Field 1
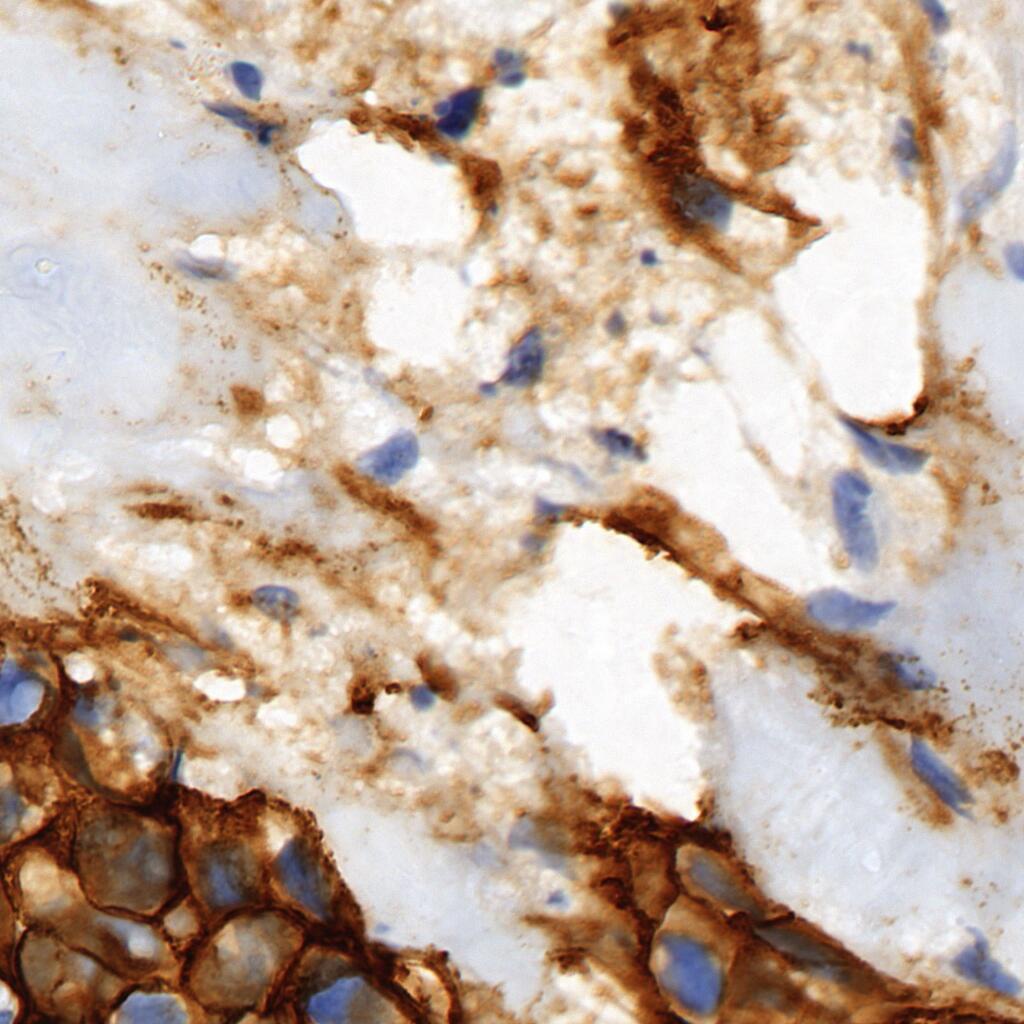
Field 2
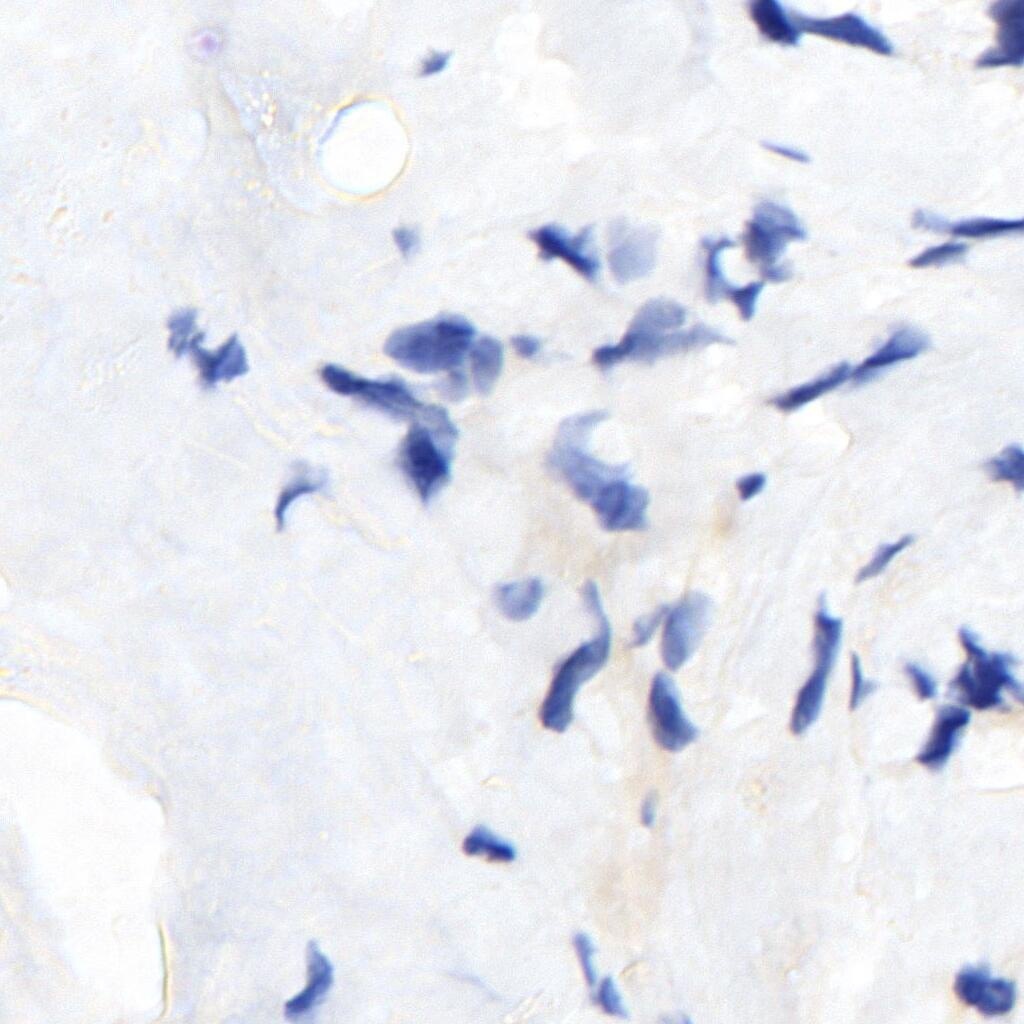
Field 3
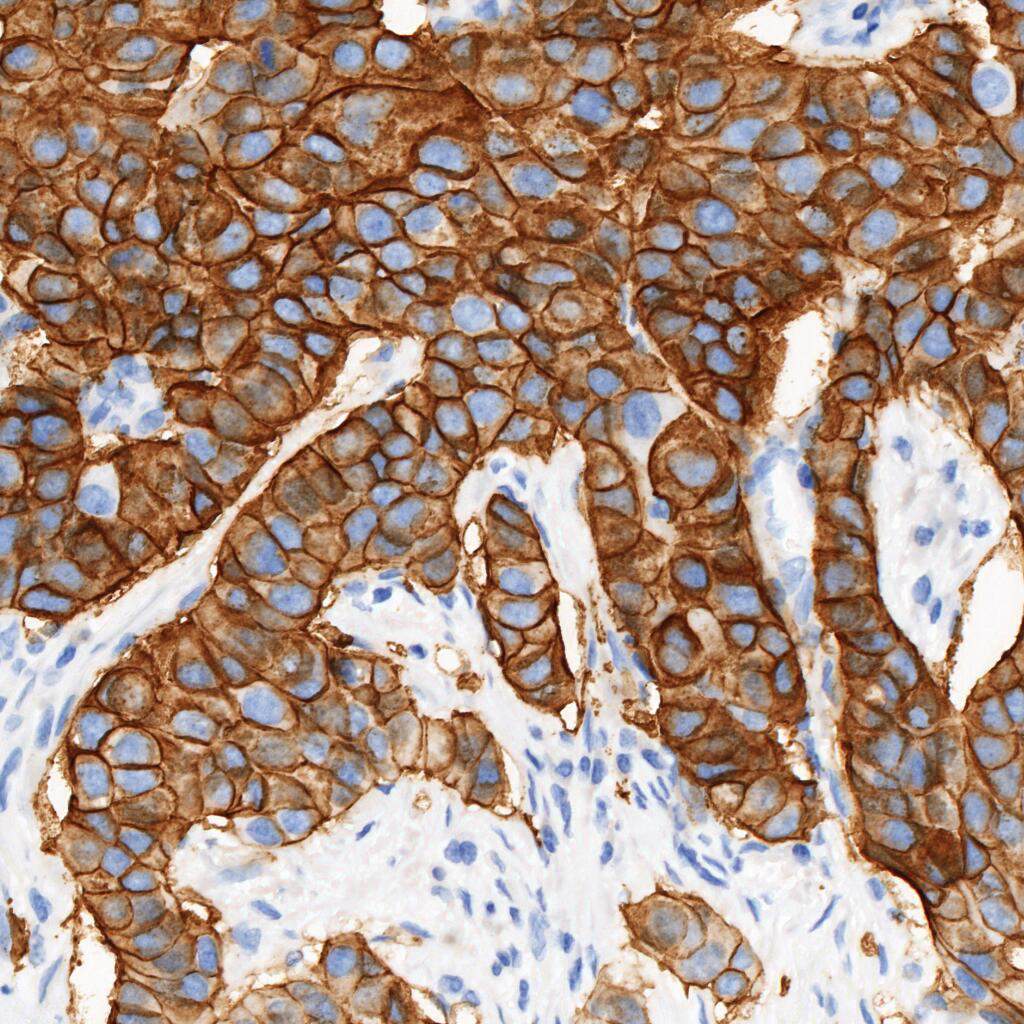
HER2 immunohistochemistry of breast cancer at high magnification.
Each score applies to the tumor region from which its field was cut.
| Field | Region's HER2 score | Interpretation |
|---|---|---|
| 1 | 3+ | positive |
| 2 | 0 | negative |
| 3 | 3+ | positive |